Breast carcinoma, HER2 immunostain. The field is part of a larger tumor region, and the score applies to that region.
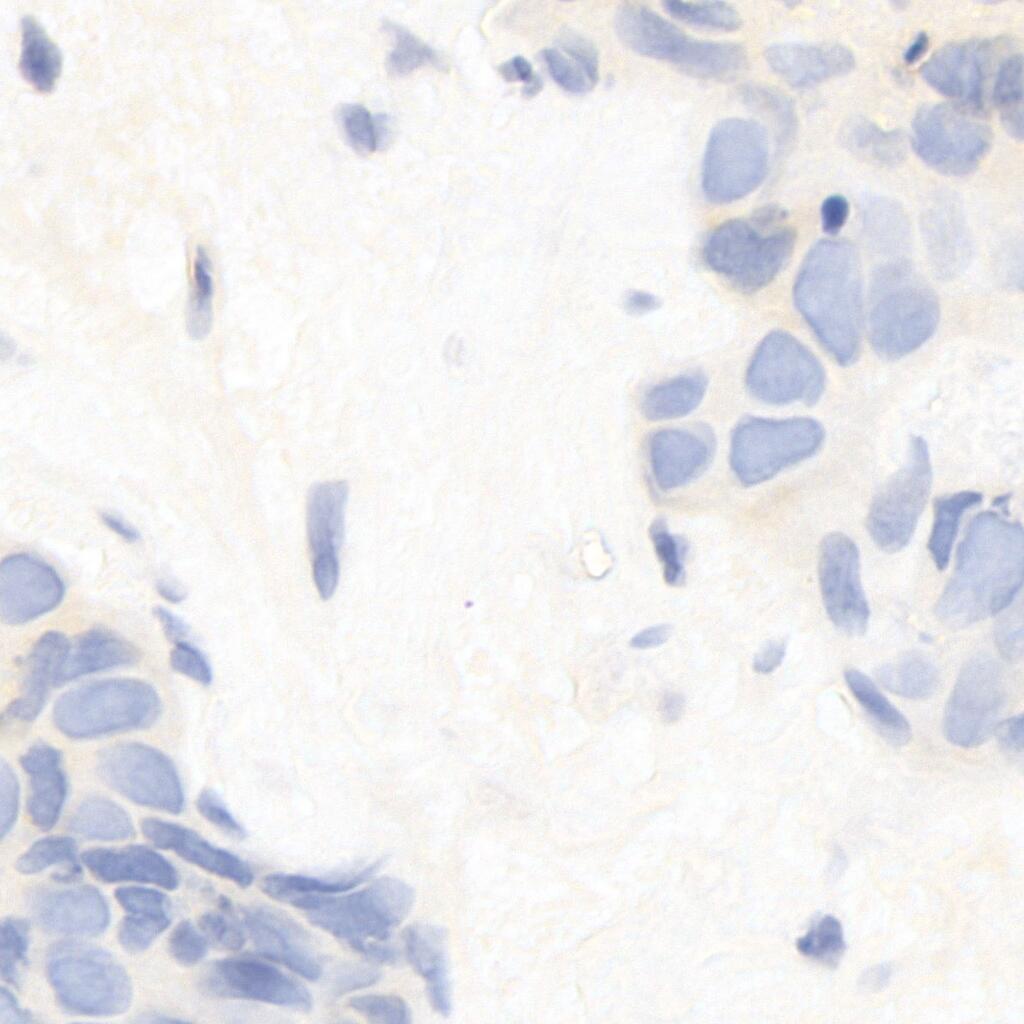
Region's HER2 IHC score: 0
Interpretation: negative